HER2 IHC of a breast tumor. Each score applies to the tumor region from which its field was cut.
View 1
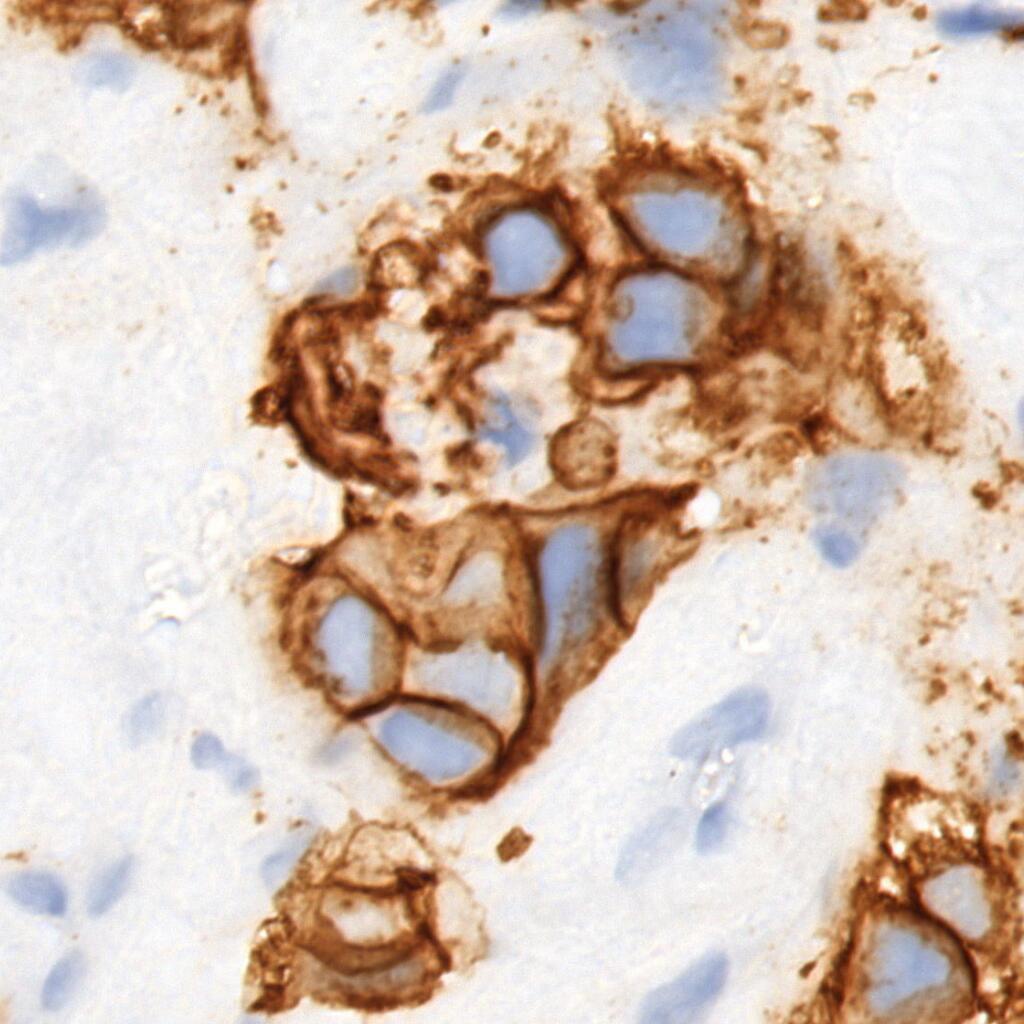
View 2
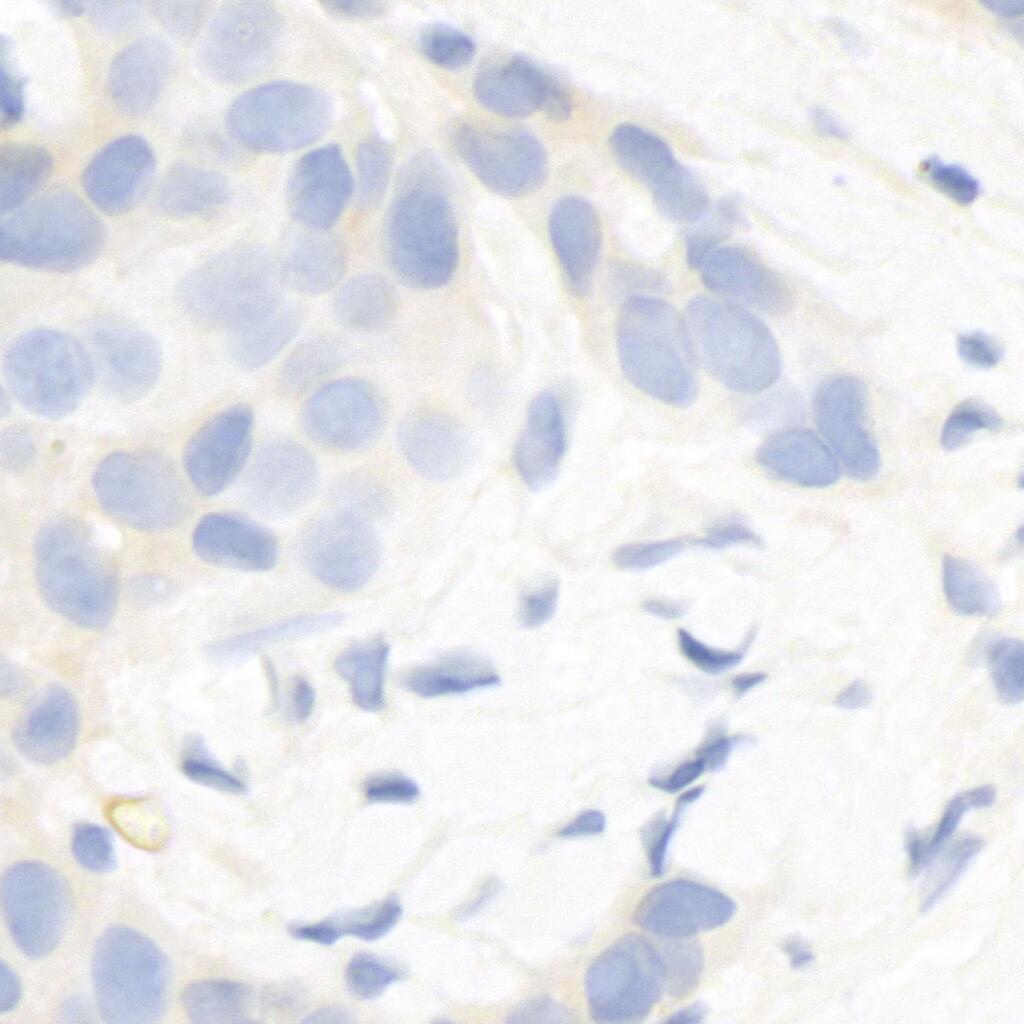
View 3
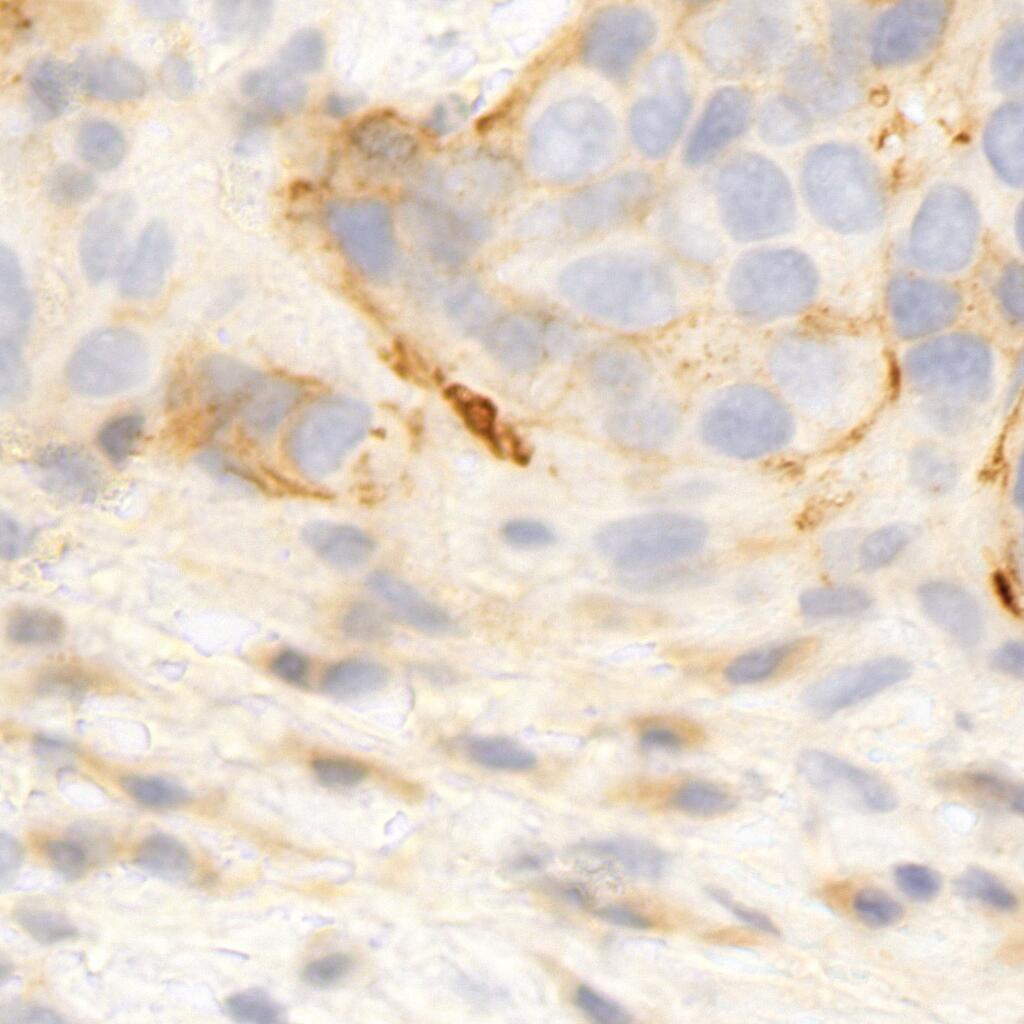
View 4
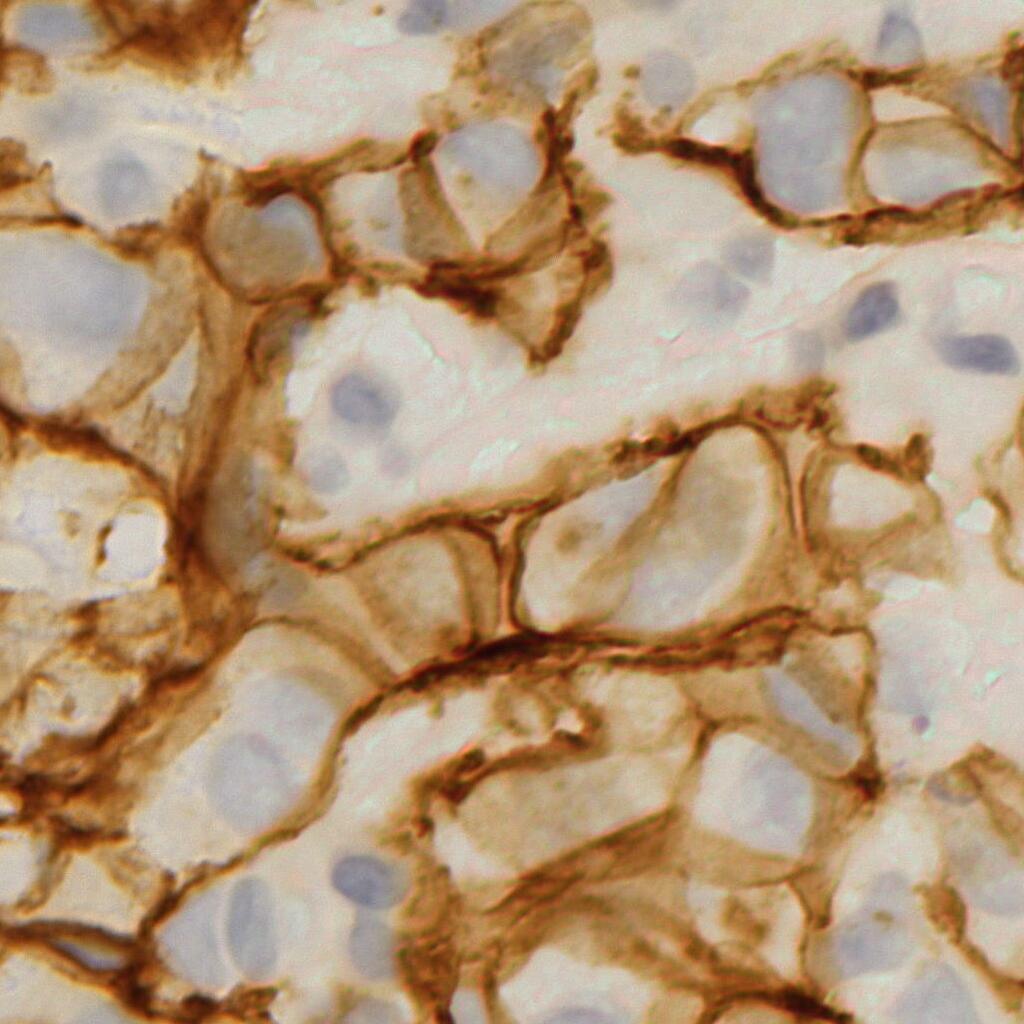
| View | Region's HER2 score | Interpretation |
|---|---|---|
| 1 | 3+ | positive |
| 2 | 0 | negative |
| 3 | 1+ | negative |
| 4 | 3+ | positive |